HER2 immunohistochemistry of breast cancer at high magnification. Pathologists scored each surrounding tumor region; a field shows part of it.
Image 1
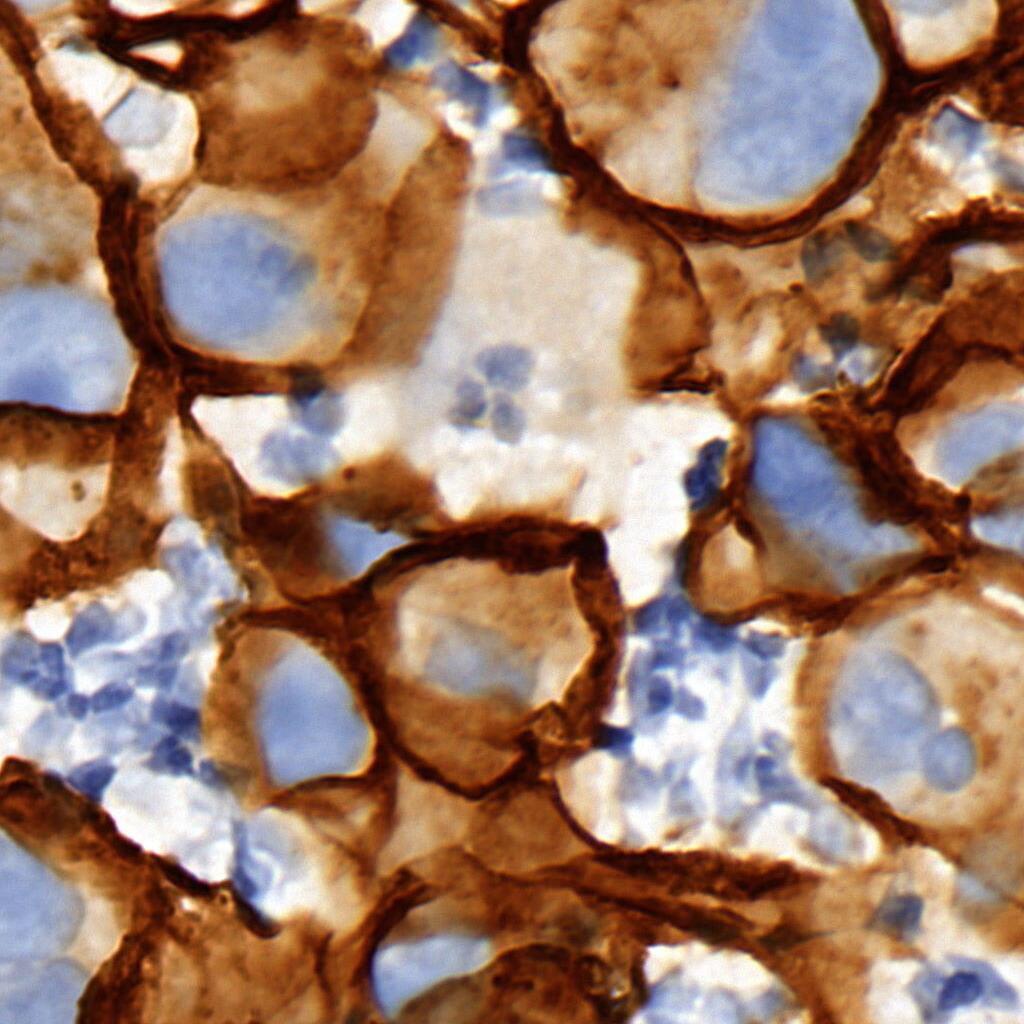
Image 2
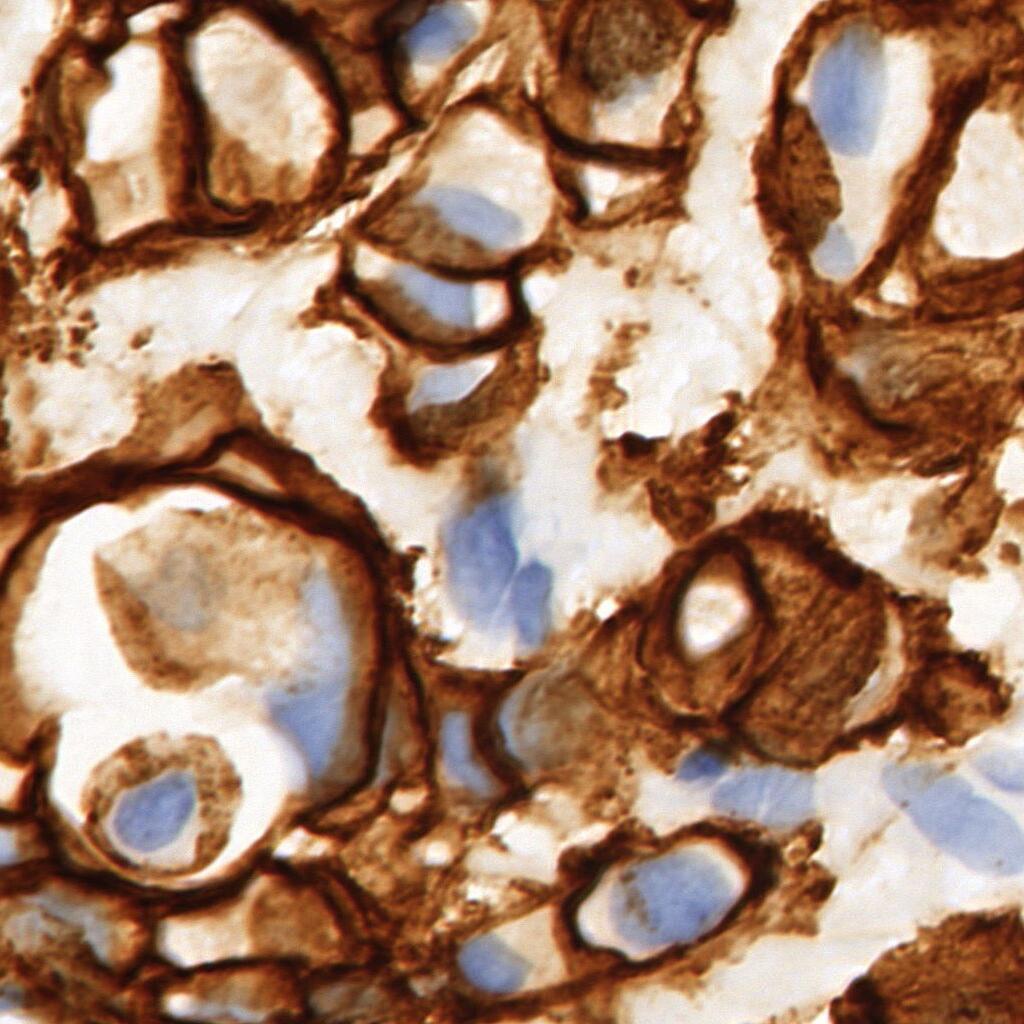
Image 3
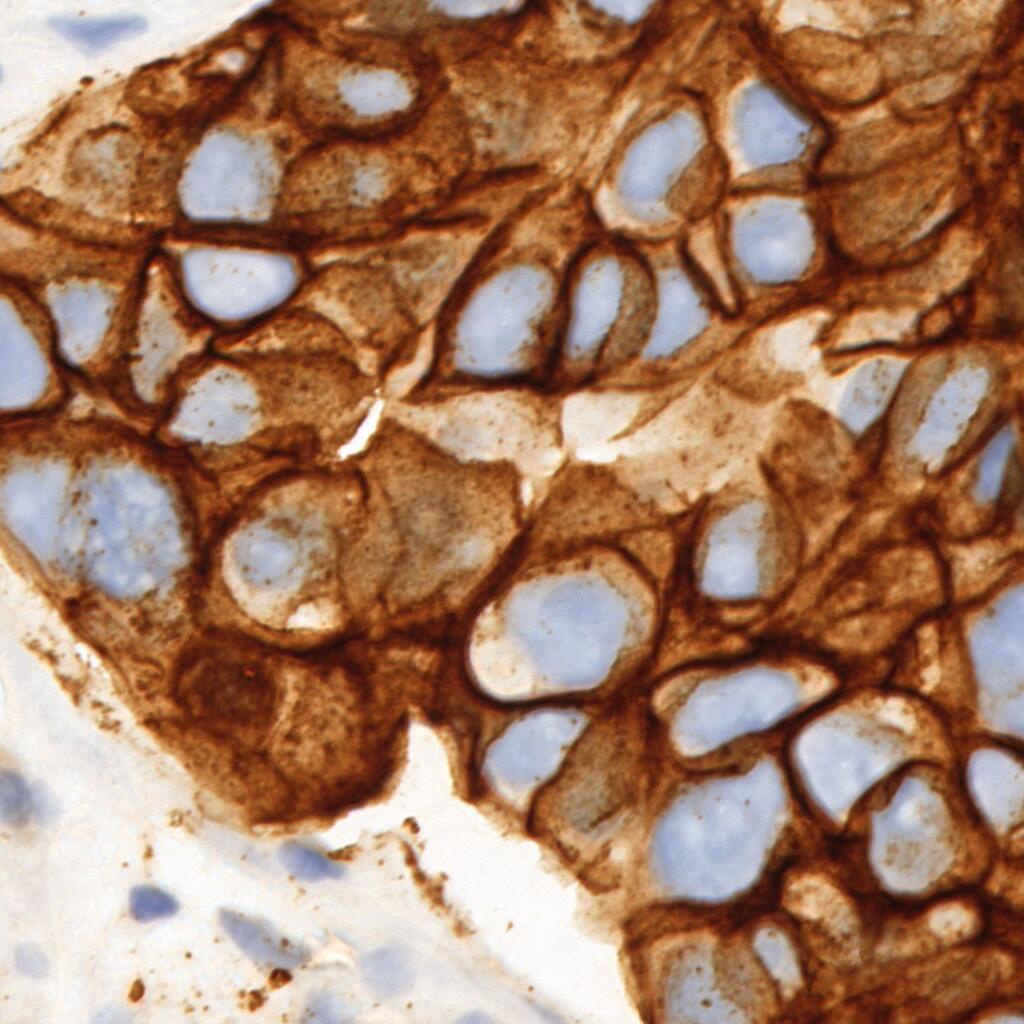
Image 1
The region scores 3+, which is positive.
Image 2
The region scores 3+, a score defined as strong, complete circumferential membrane staining in more than 10% of tumor cells. The result is positive.
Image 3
IHC score of the tumor region: 3+ (positive).